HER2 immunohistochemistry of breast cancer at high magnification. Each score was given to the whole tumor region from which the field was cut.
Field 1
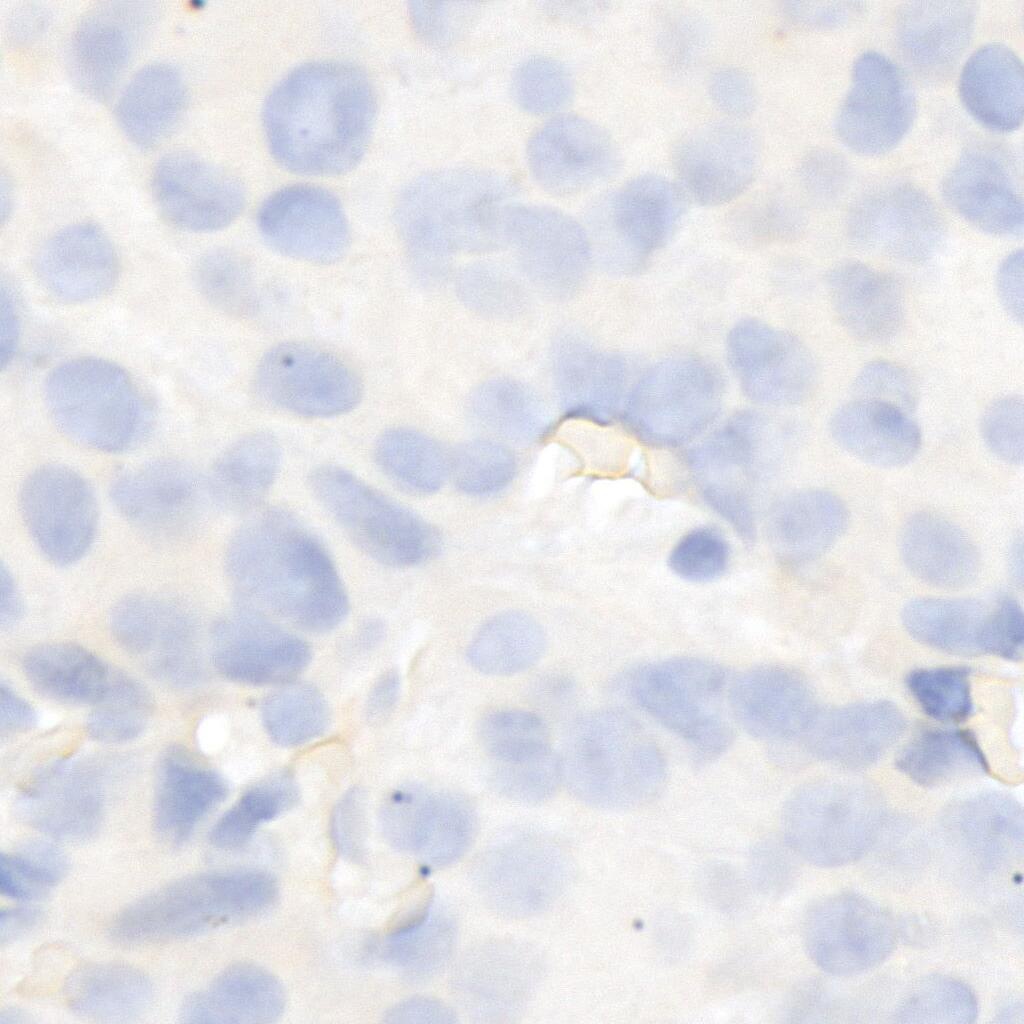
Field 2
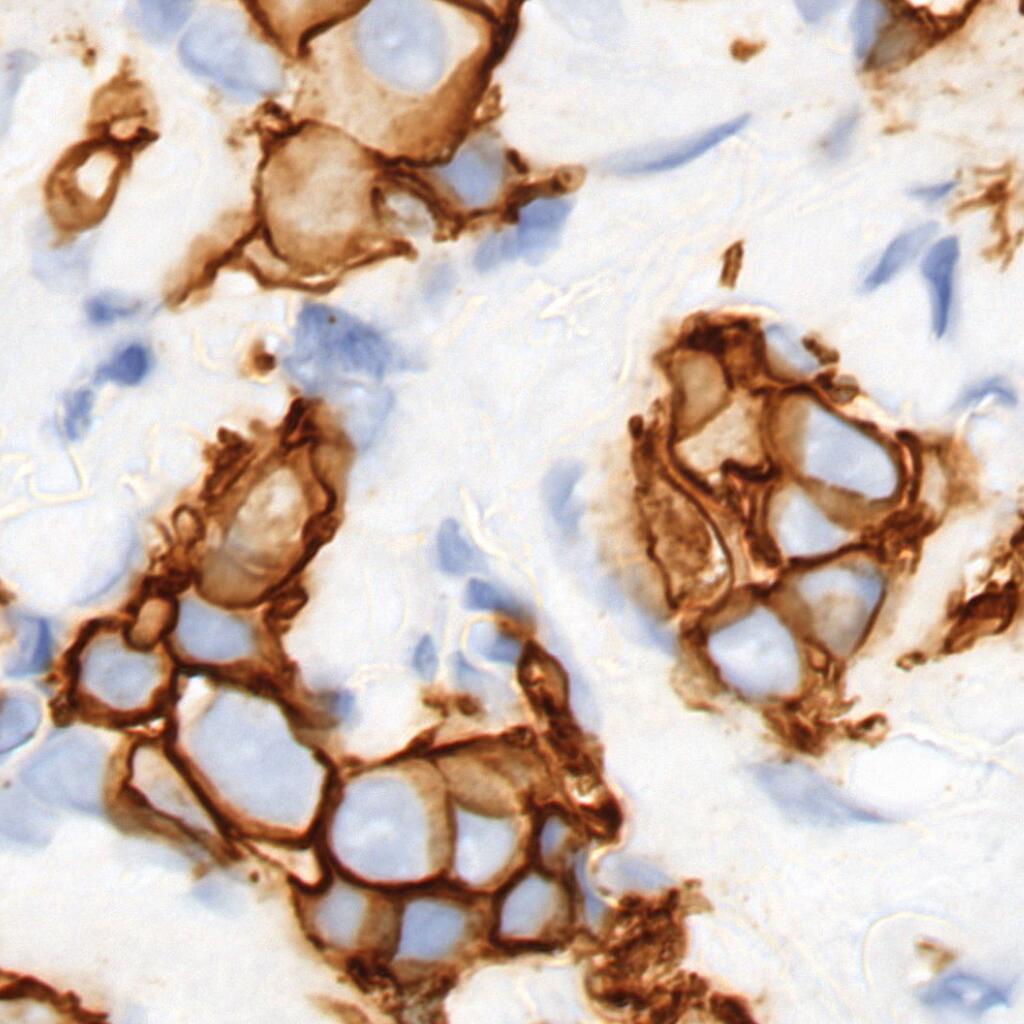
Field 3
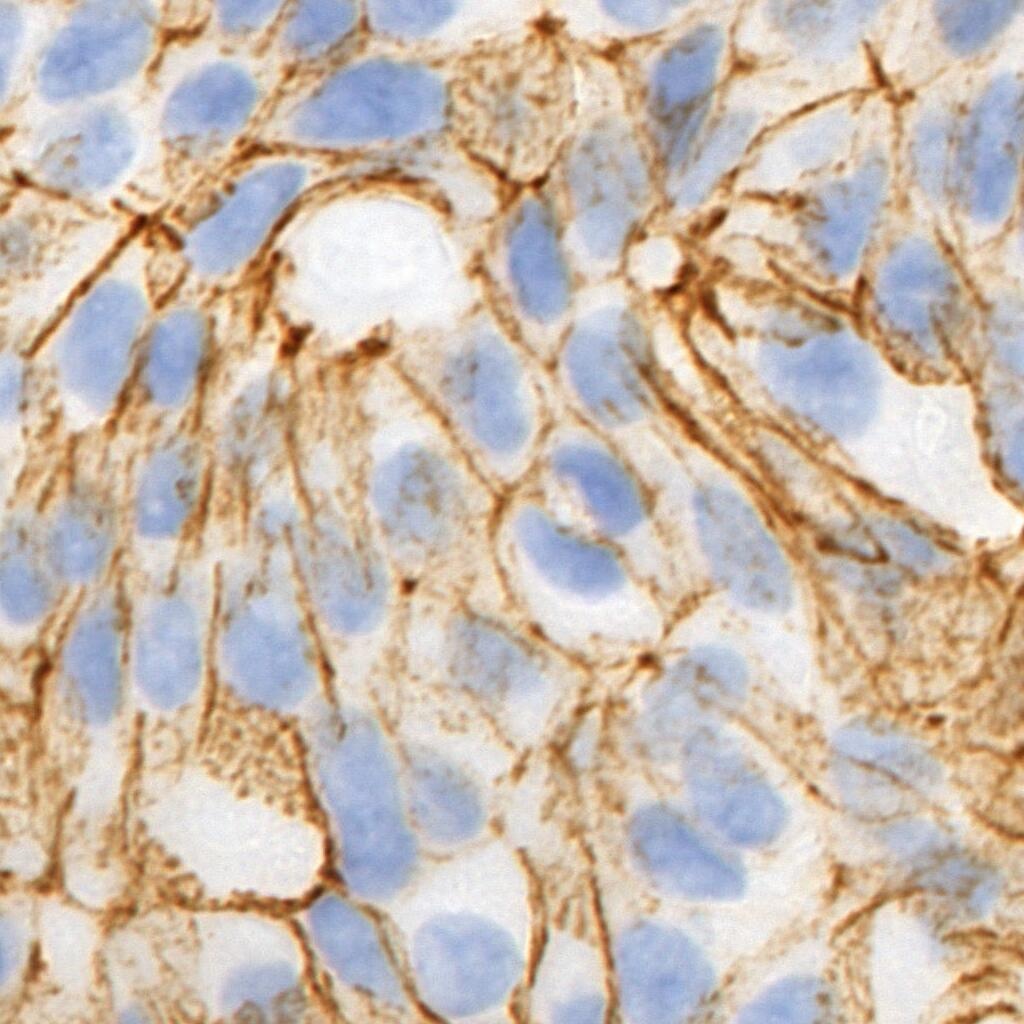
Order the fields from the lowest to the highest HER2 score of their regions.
Field 1 (0), Field 3 (2+), Field 2 (3+).
Field 1: negative.
Field 2: positive.
Field 3: equivocal.